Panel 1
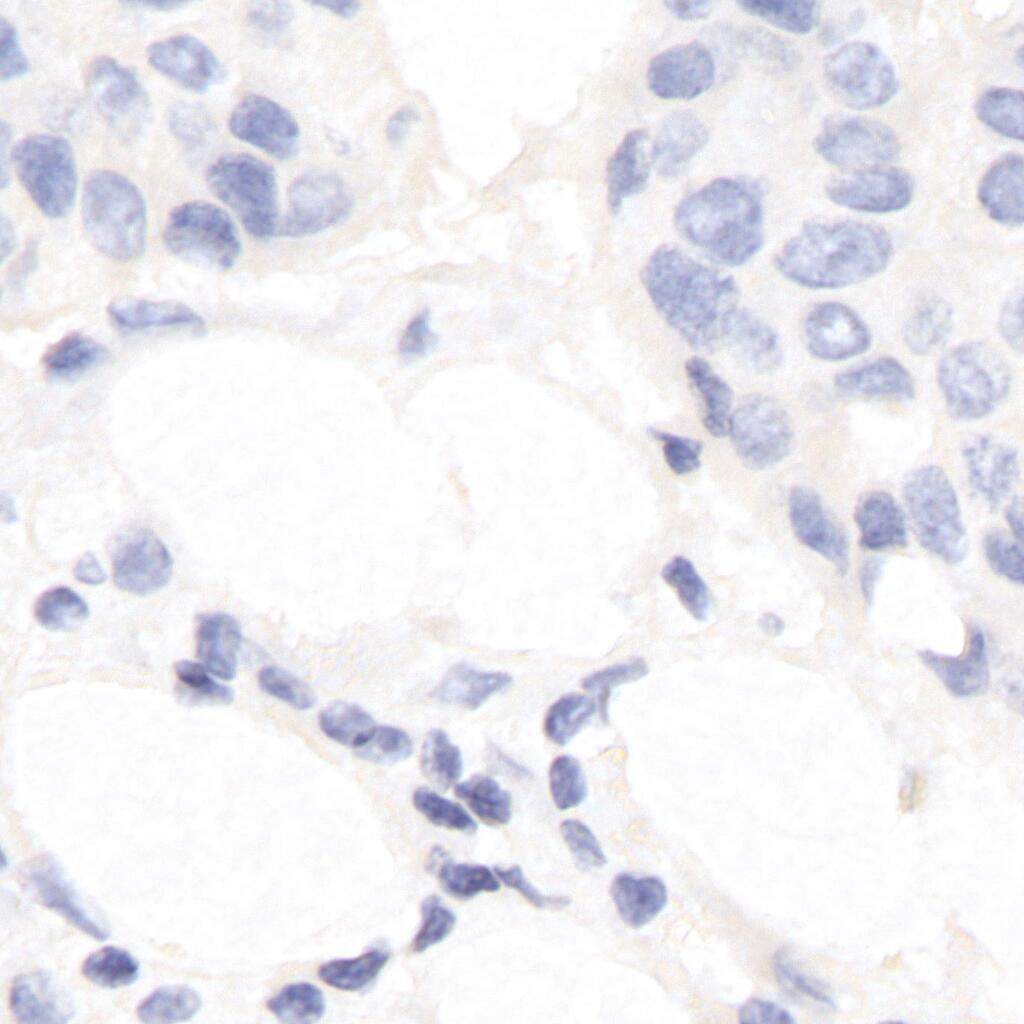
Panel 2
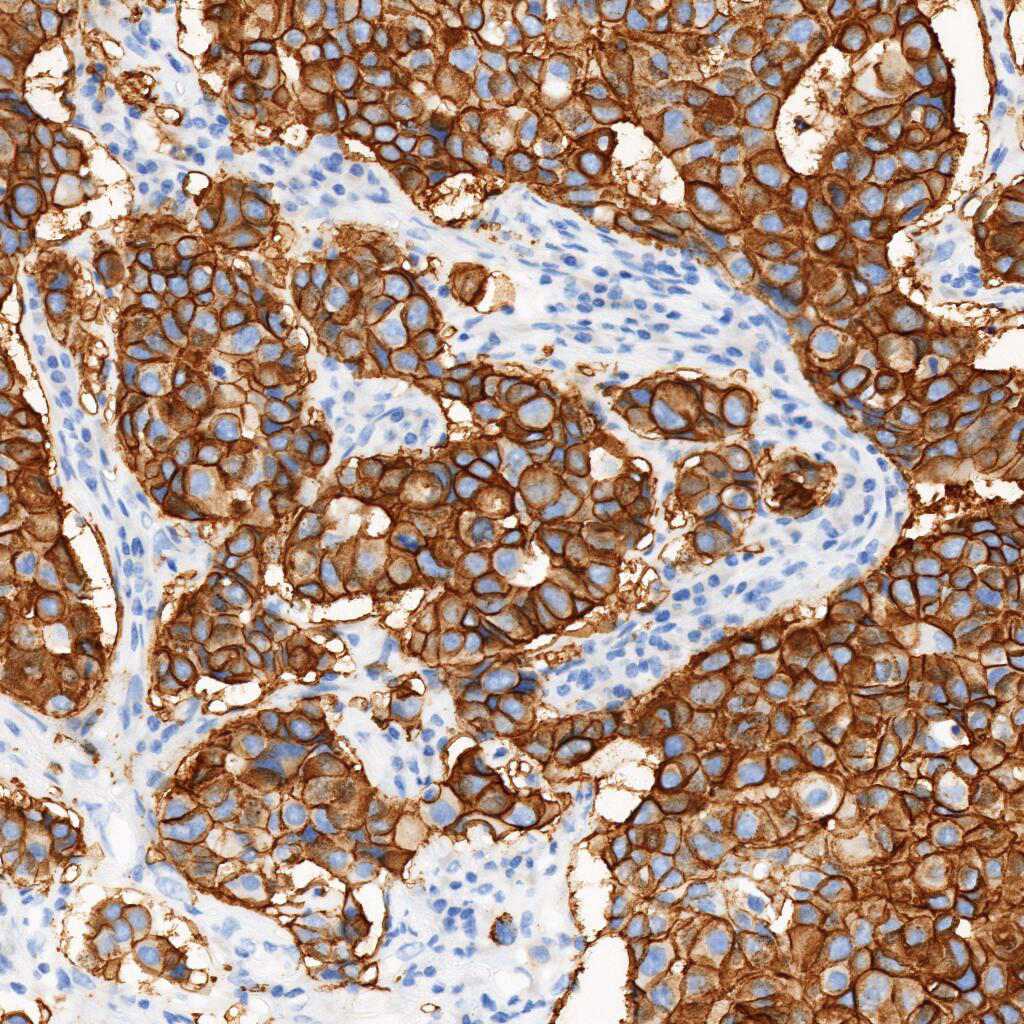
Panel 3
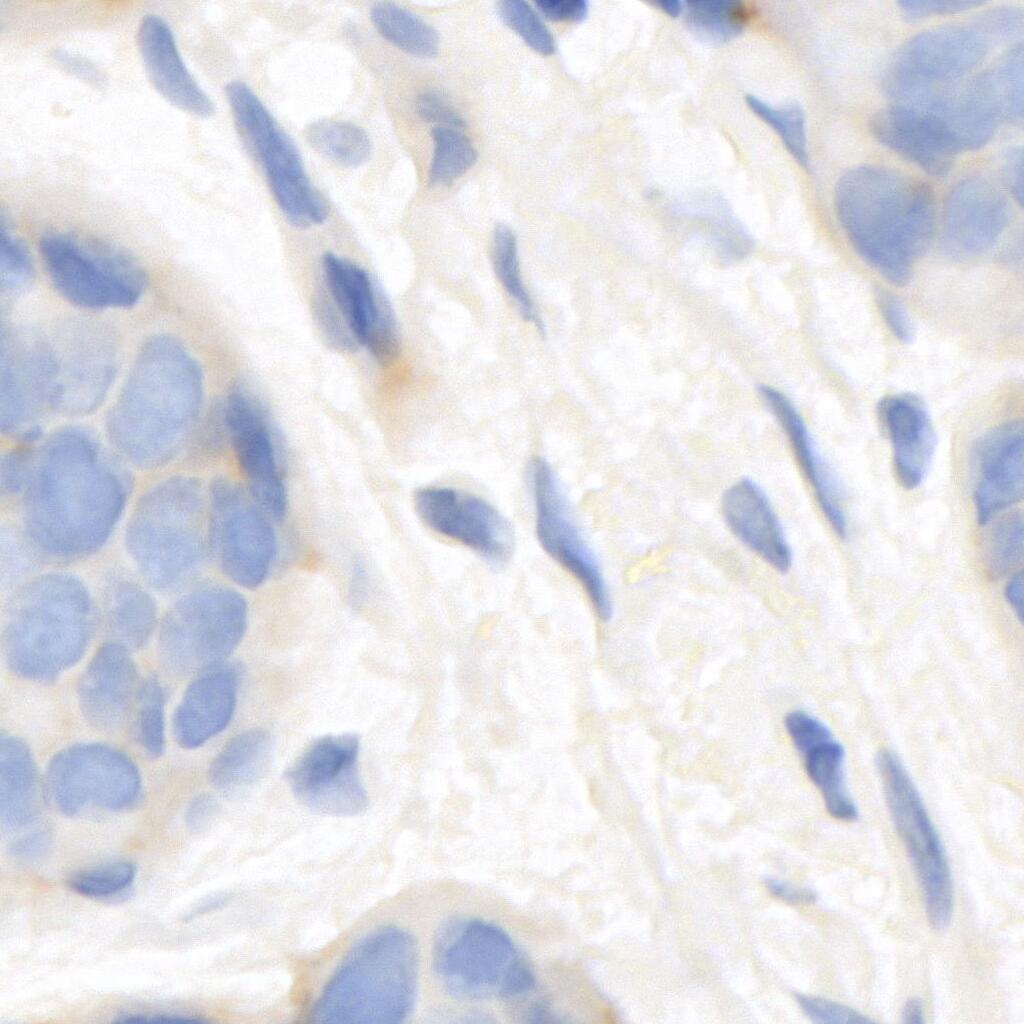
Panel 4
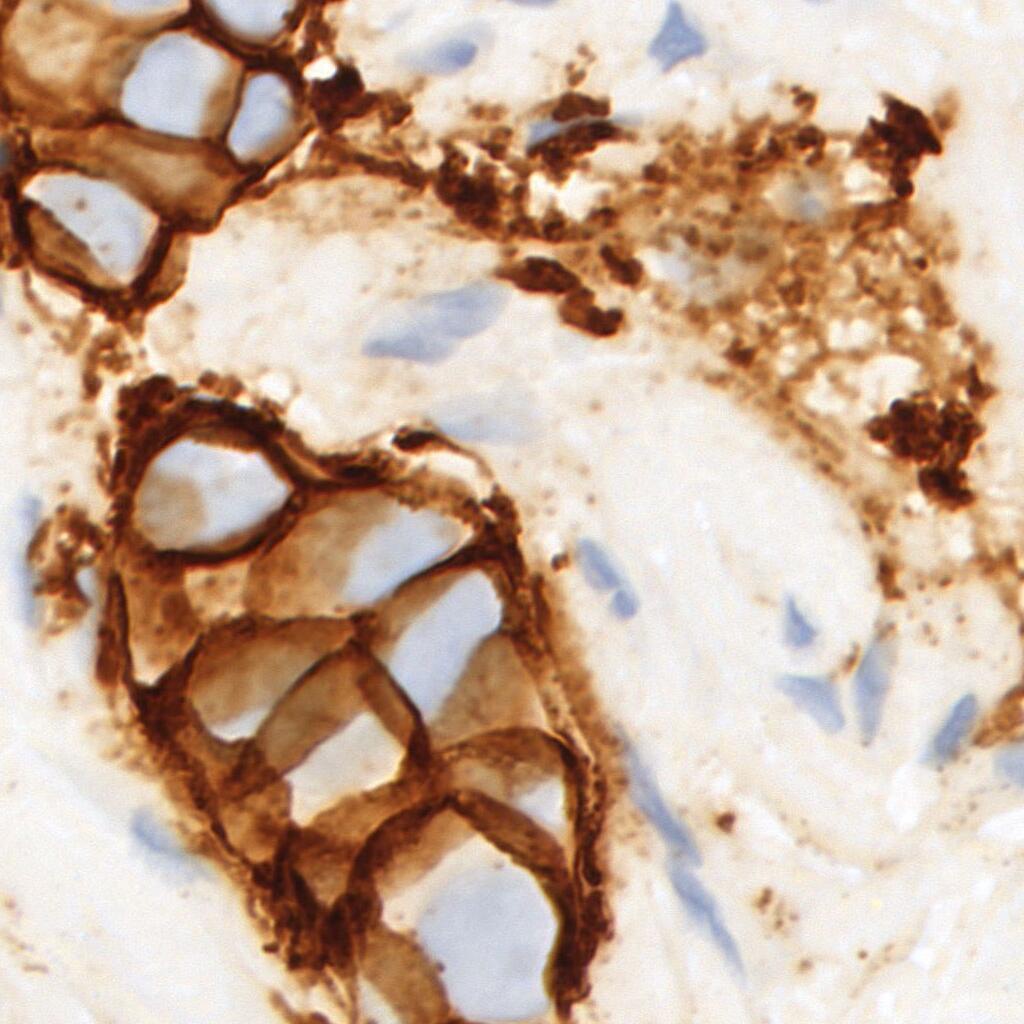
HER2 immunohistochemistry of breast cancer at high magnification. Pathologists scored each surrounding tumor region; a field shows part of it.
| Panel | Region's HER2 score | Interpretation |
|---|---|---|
| 1 | 0 | negative |
| 2 | 3+ | positive |
| 3 | 1+ | negative |
| 4 | 3+ | positive |